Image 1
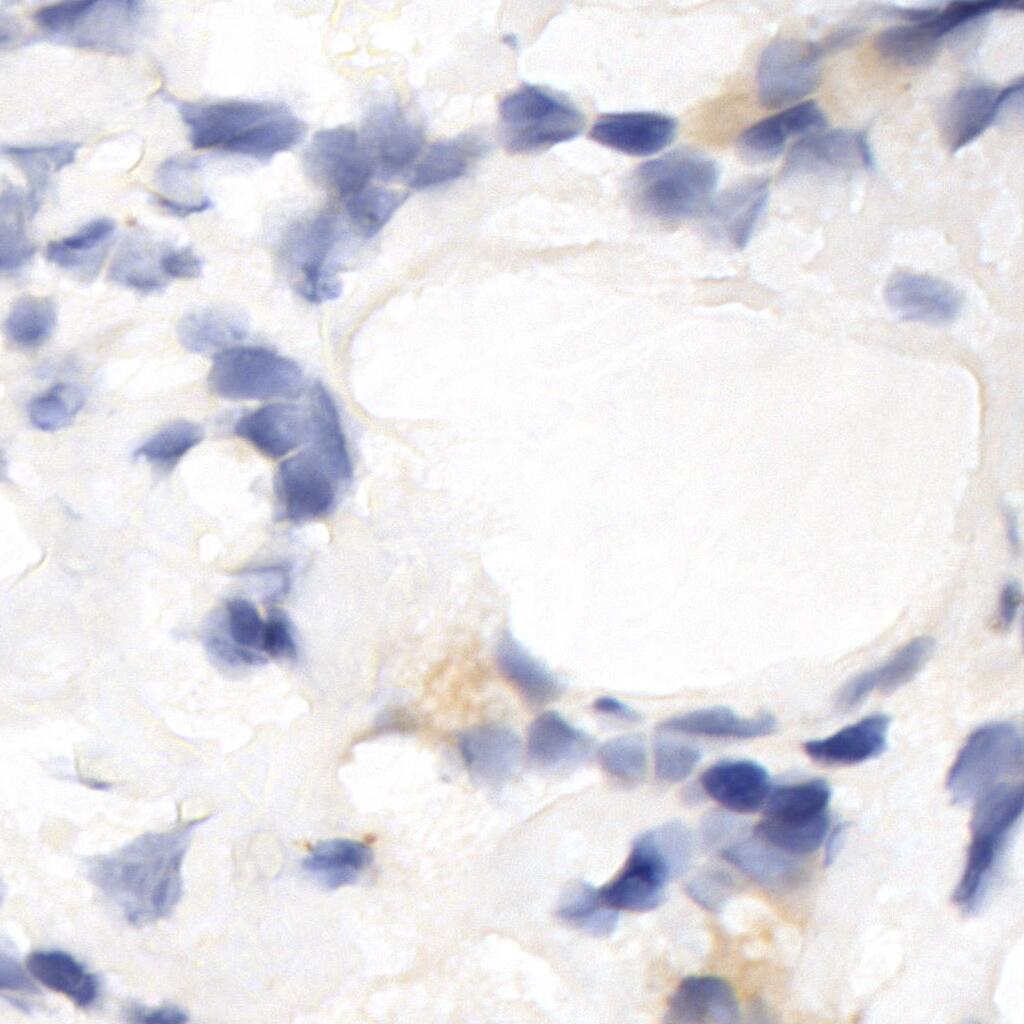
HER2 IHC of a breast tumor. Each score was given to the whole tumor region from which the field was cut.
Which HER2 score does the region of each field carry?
The region scores 0, which is negative. One field does not decide a patient's score, which is read over all tumor cells in the specimen.
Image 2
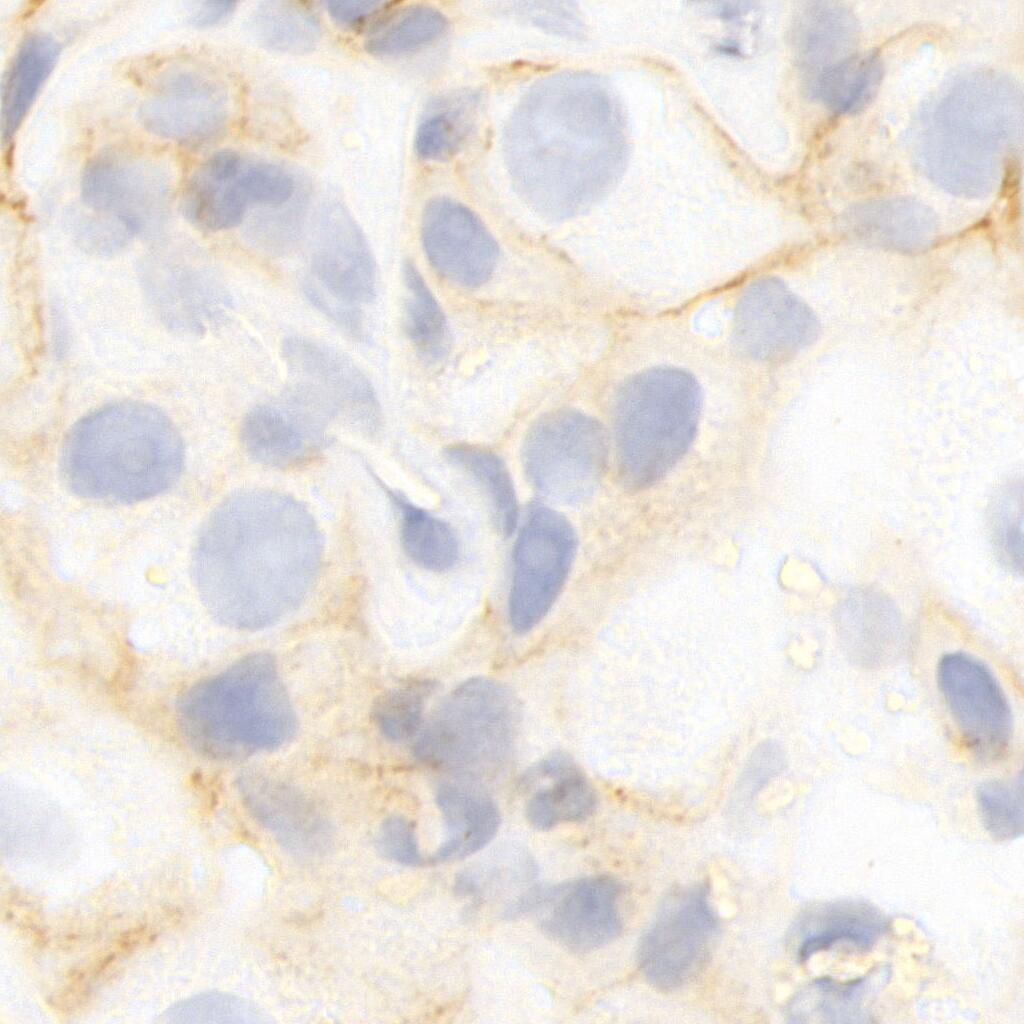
The region is negative for HER2 by immunohistochemistry (score 1+).
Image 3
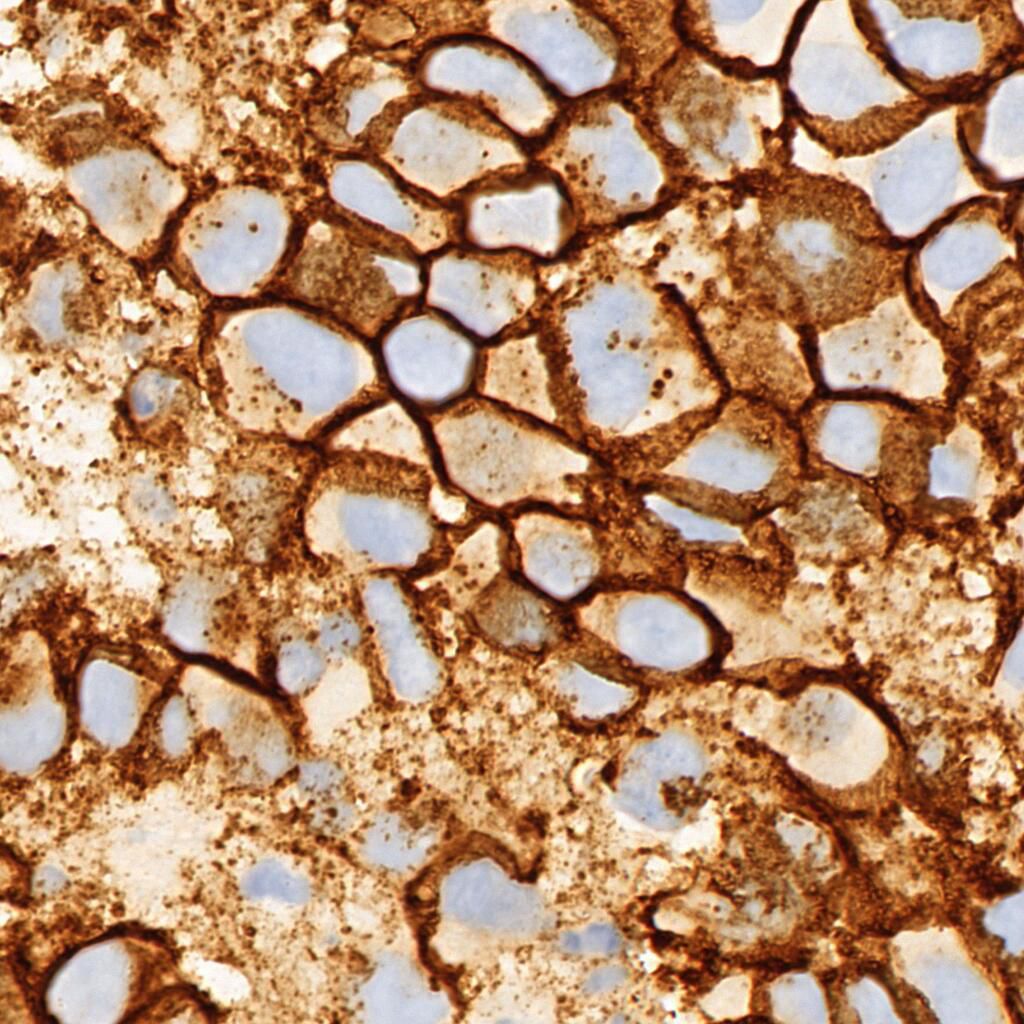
IHC score of the tumor region: 3+, positive.